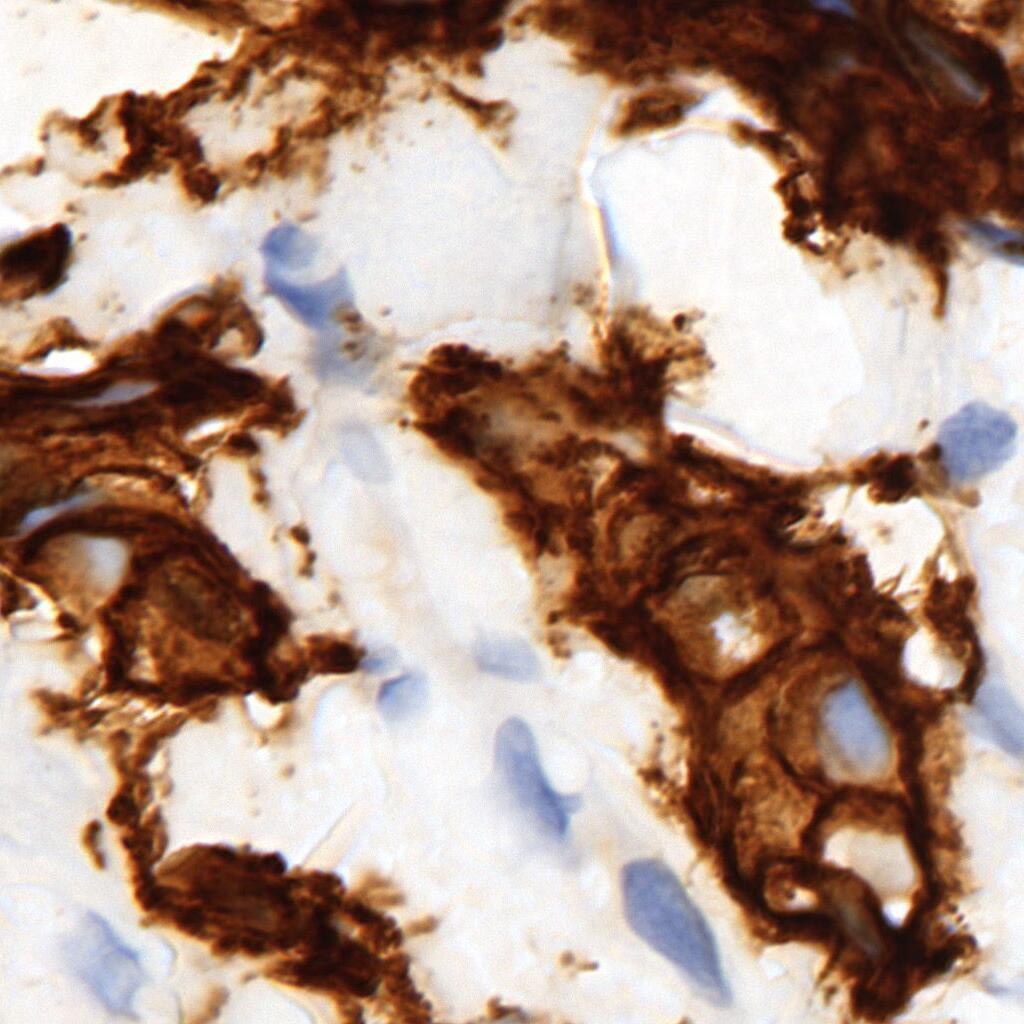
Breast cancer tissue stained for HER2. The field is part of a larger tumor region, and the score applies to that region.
IHC score of the tumor region: 3+, positive.